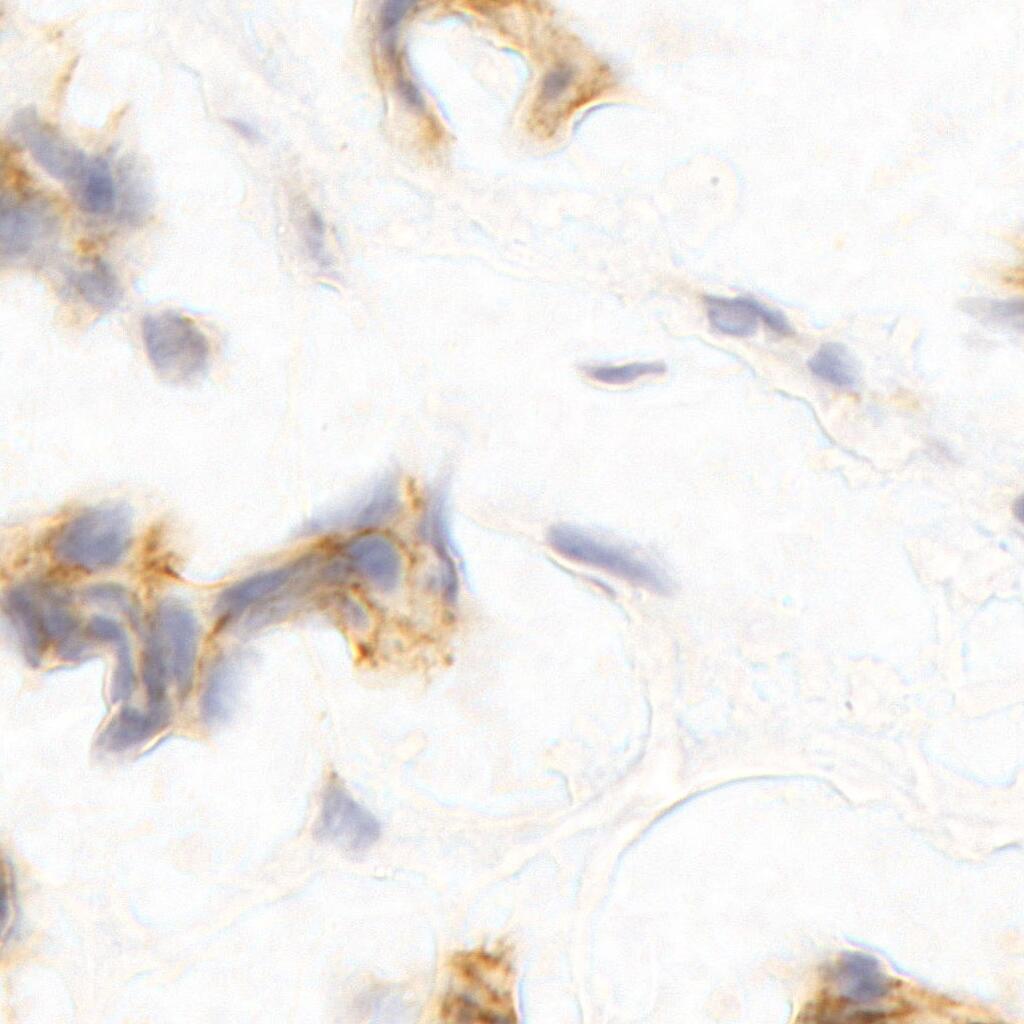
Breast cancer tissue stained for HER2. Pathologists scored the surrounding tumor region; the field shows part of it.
The region scores 1+, a score defined as faint or weak, incomplete membrane staining. The result is negative. A patient's HER2 score is read over the whole tumor, not one field.